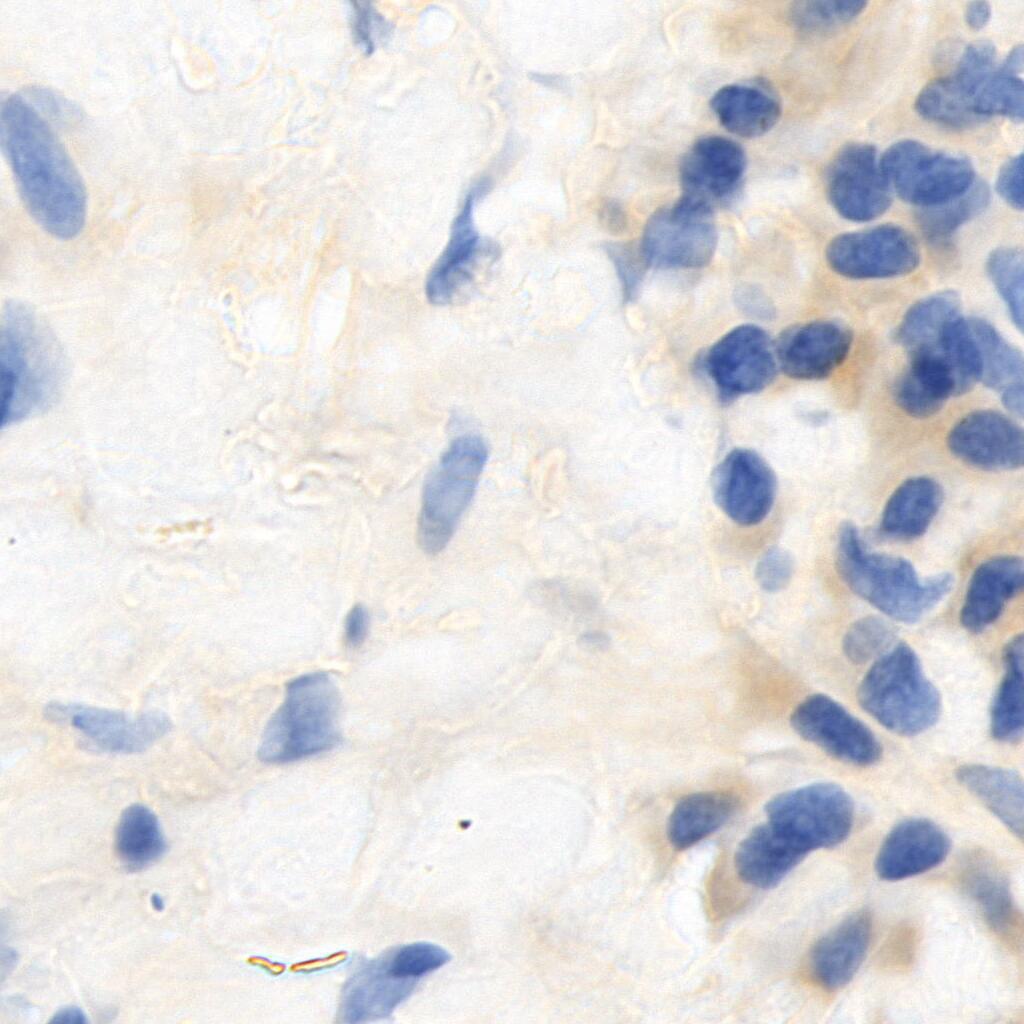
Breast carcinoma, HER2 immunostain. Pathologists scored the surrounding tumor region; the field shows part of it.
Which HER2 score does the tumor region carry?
The region scores 0, which is negative.